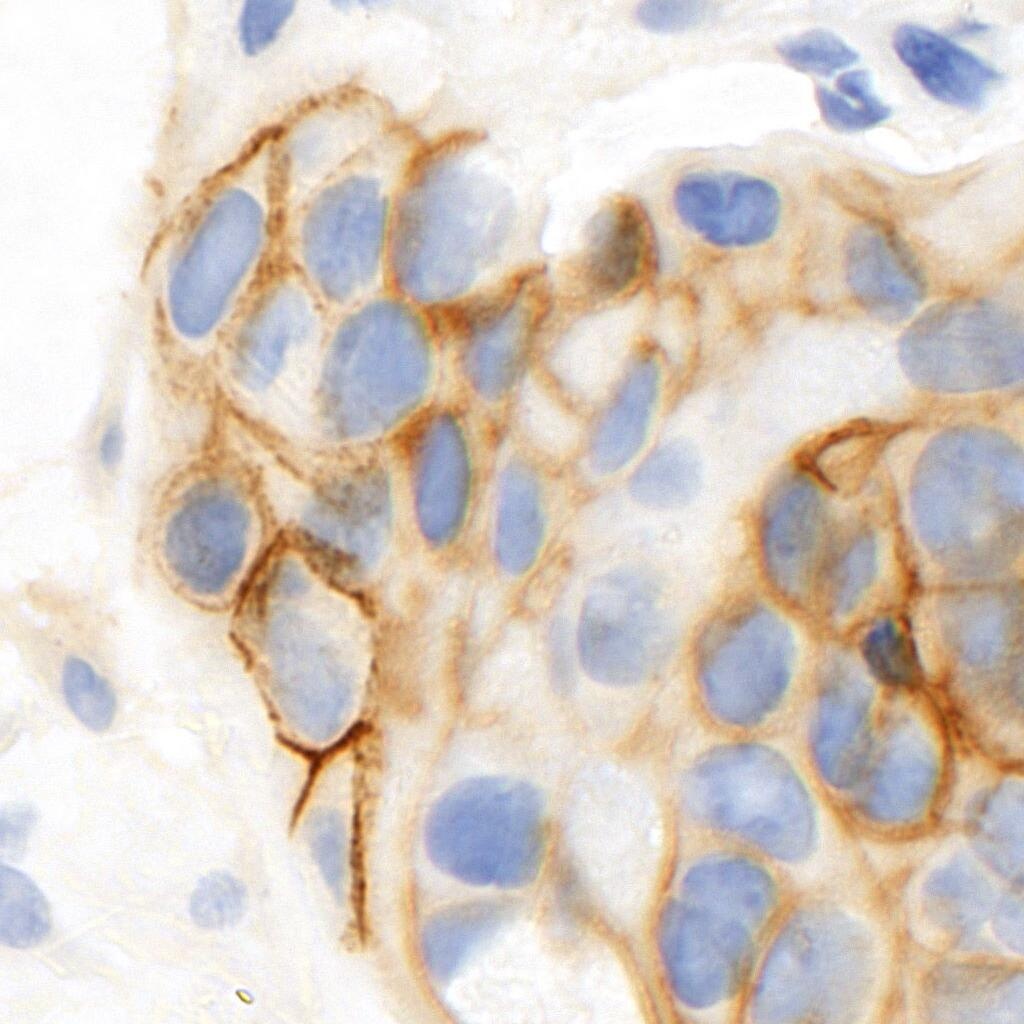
Breast carcinoma, HER2 immunostain.
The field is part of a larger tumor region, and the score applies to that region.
HER2 score of the region: 2+ (equivocal).